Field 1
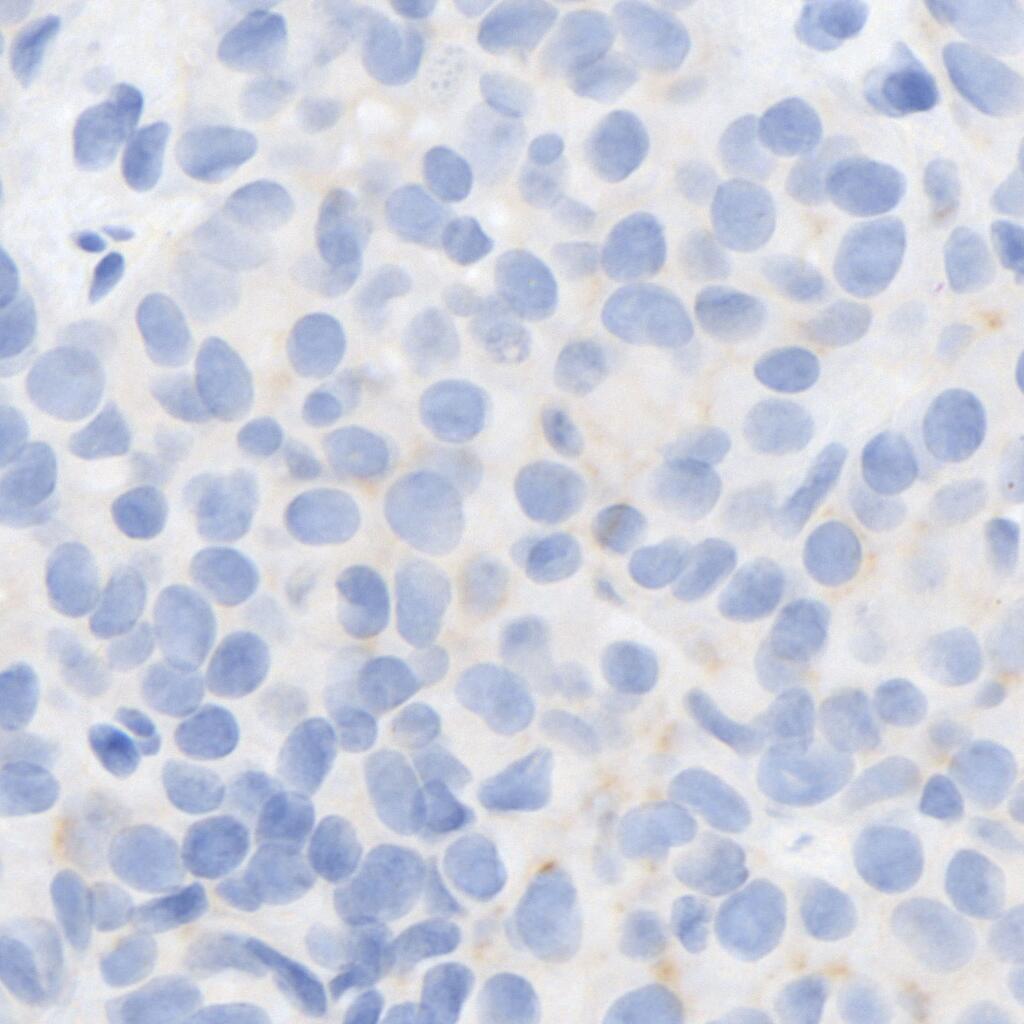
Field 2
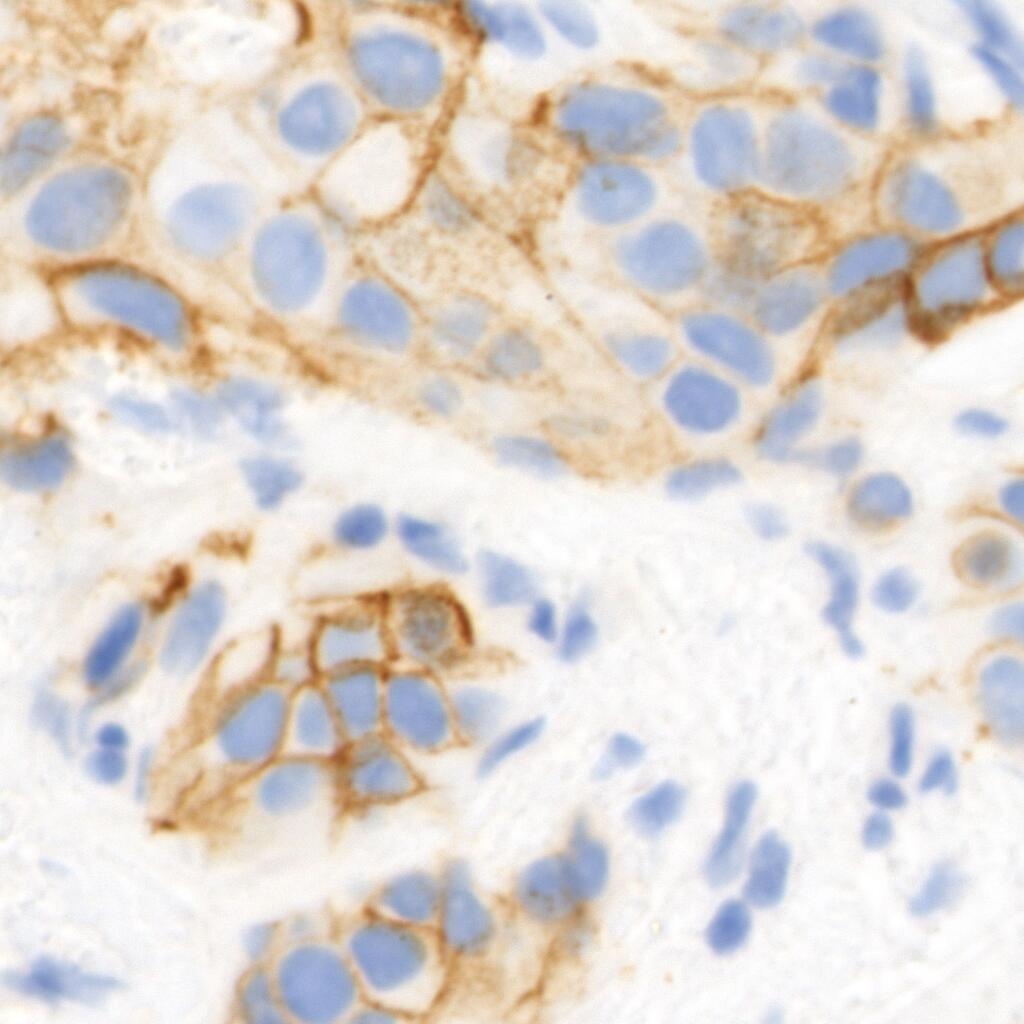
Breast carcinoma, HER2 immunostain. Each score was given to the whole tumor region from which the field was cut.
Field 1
The region is negative for HER2 by immunohistochemistry (score 0).
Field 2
IHC score of the tumor region: 2+ (equivocal).